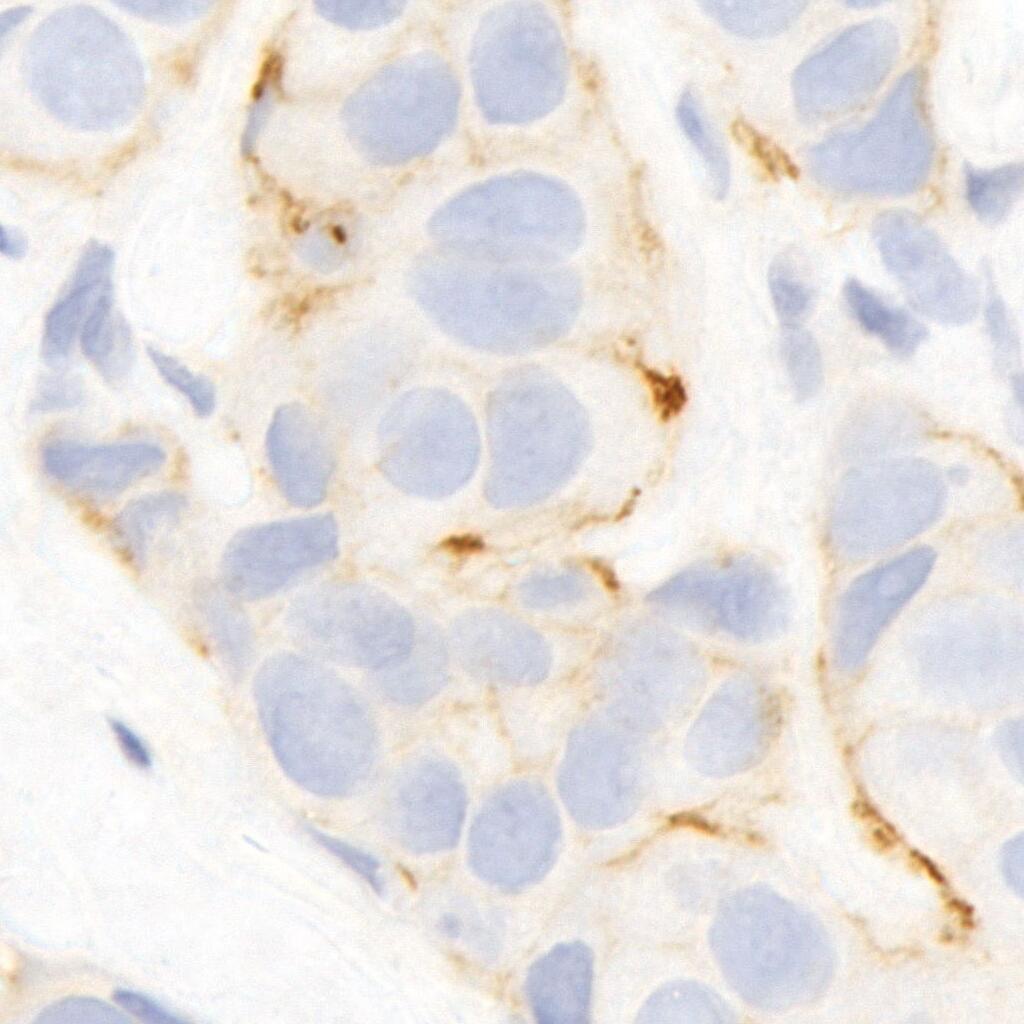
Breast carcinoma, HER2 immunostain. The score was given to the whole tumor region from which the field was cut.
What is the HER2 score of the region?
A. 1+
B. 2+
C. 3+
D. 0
A. 1+